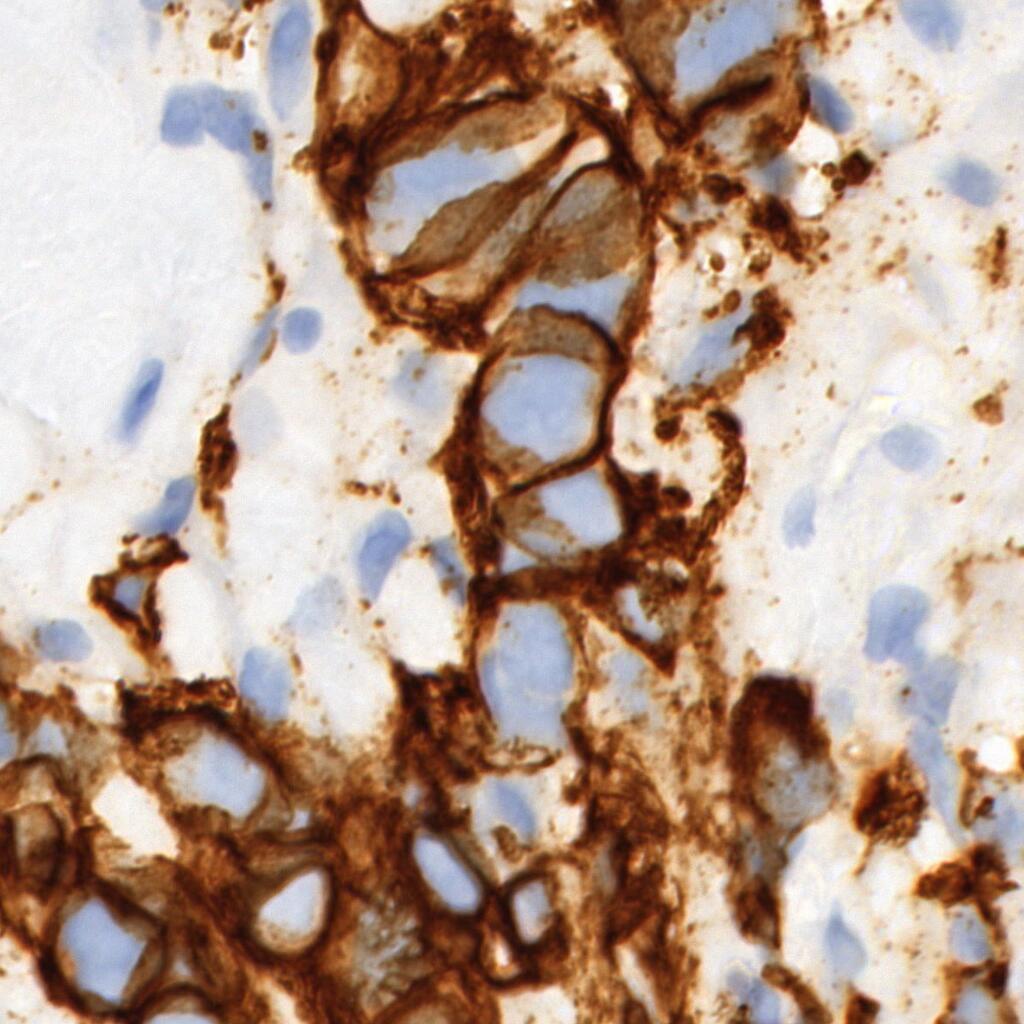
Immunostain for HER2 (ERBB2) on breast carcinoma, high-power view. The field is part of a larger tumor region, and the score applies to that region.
The region scores 3+, a score defined as strong, complete circumferential membrane staining in more than 10% of tumor cells. The result is positive.